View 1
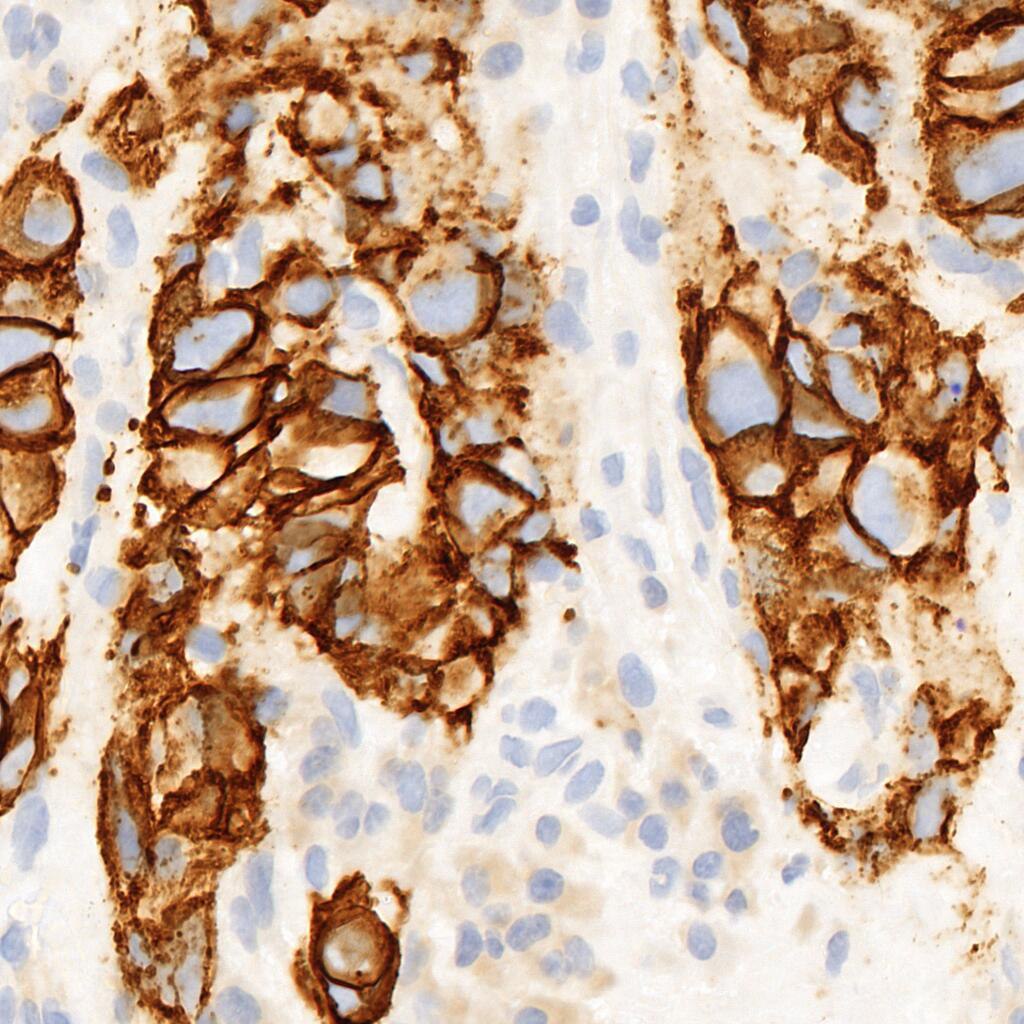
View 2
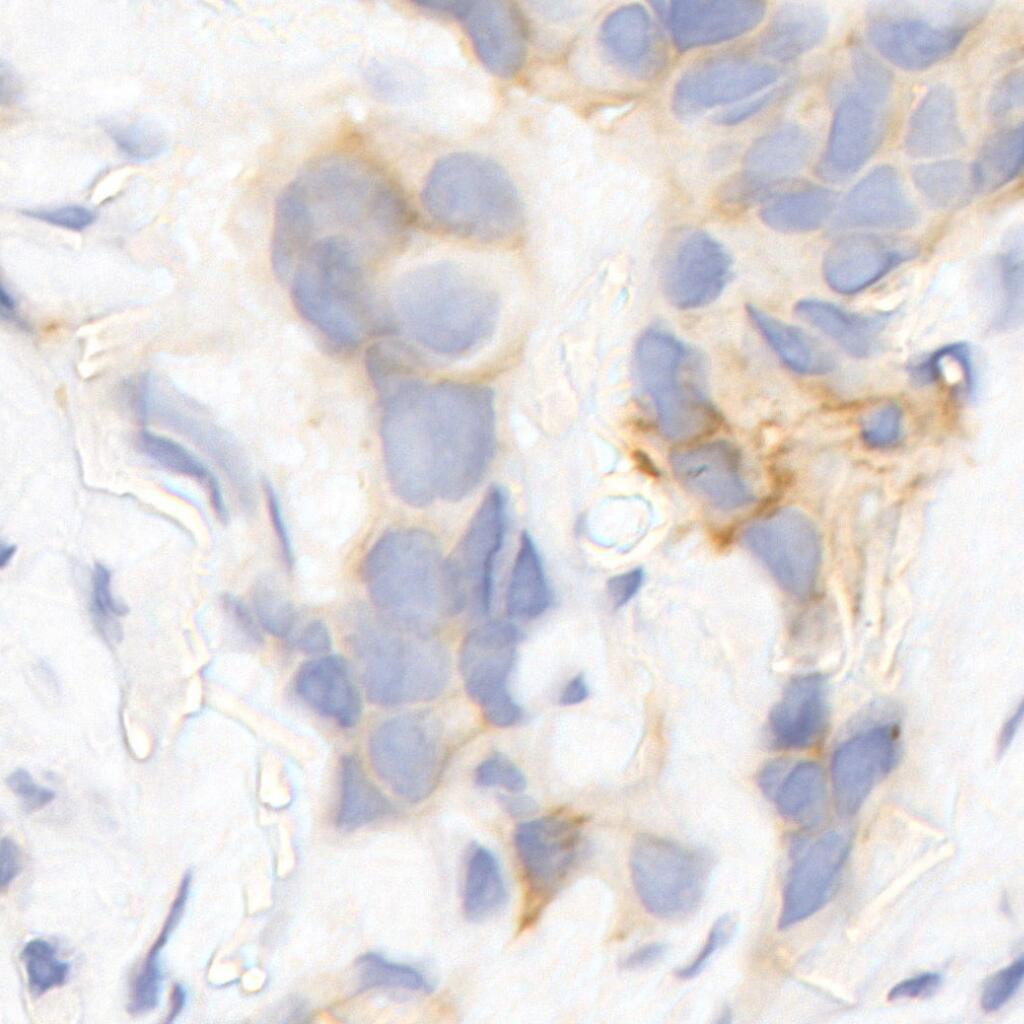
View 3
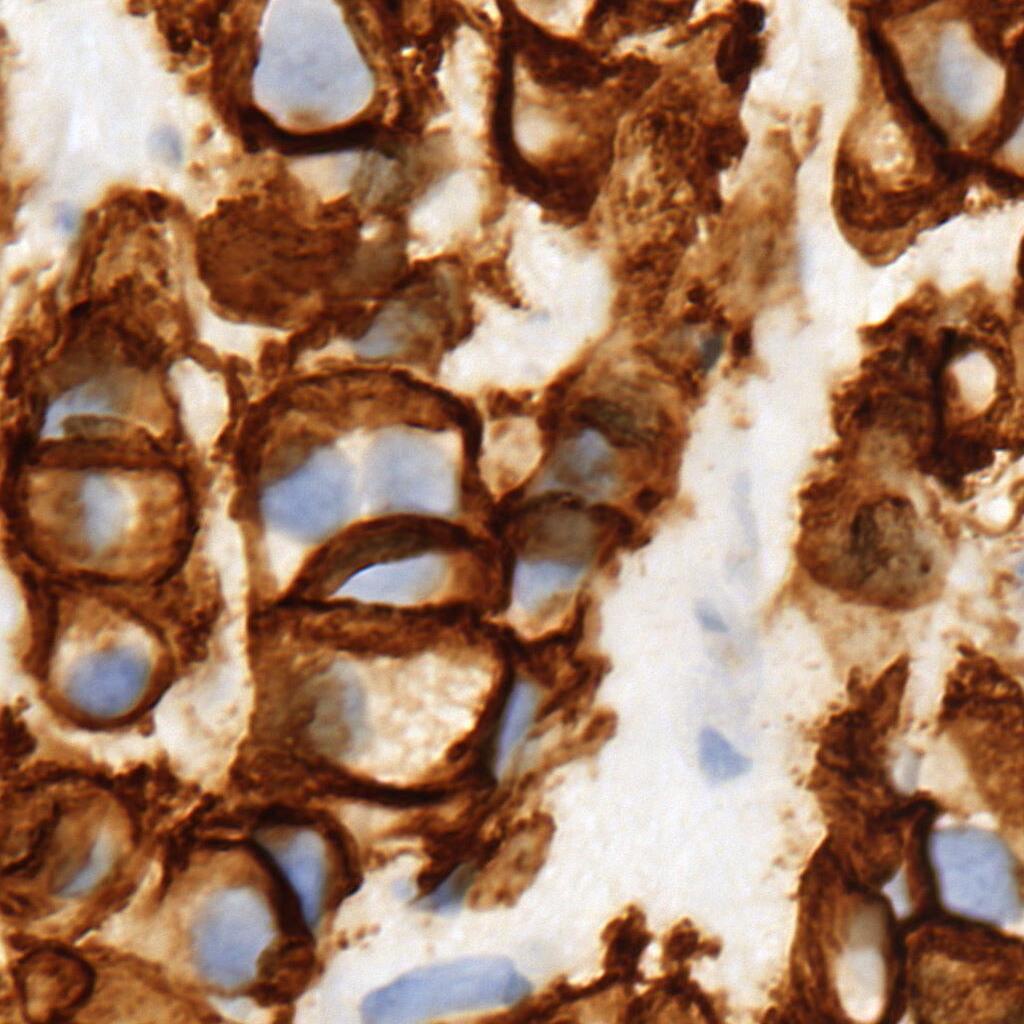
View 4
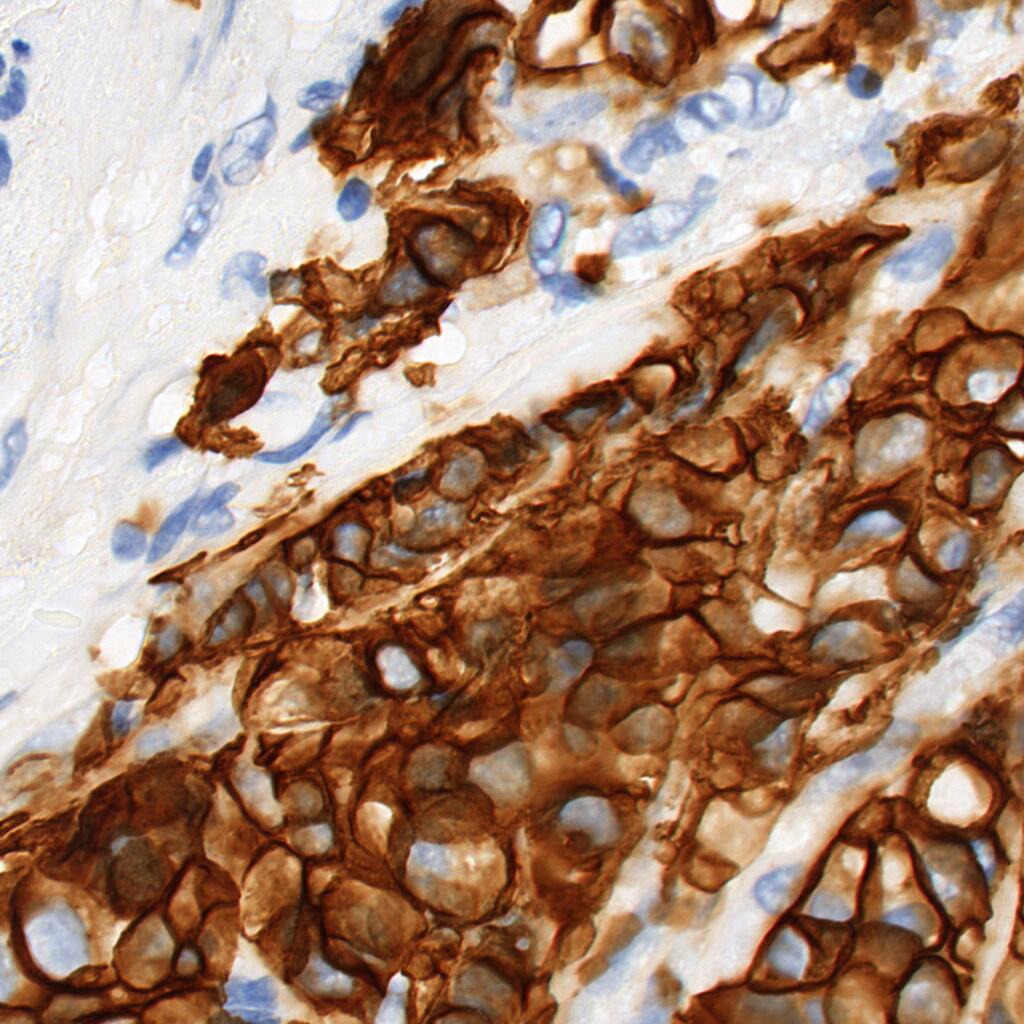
Breast carcinoma, HER2 immunostain.
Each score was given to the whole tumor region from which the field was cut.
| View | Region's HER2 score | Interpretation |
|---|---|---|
| 1 | 3+ | positive |
| 2 | 1+ | negative |
| 3 | 3+ | positive |
| 4 | 3+ | positive |